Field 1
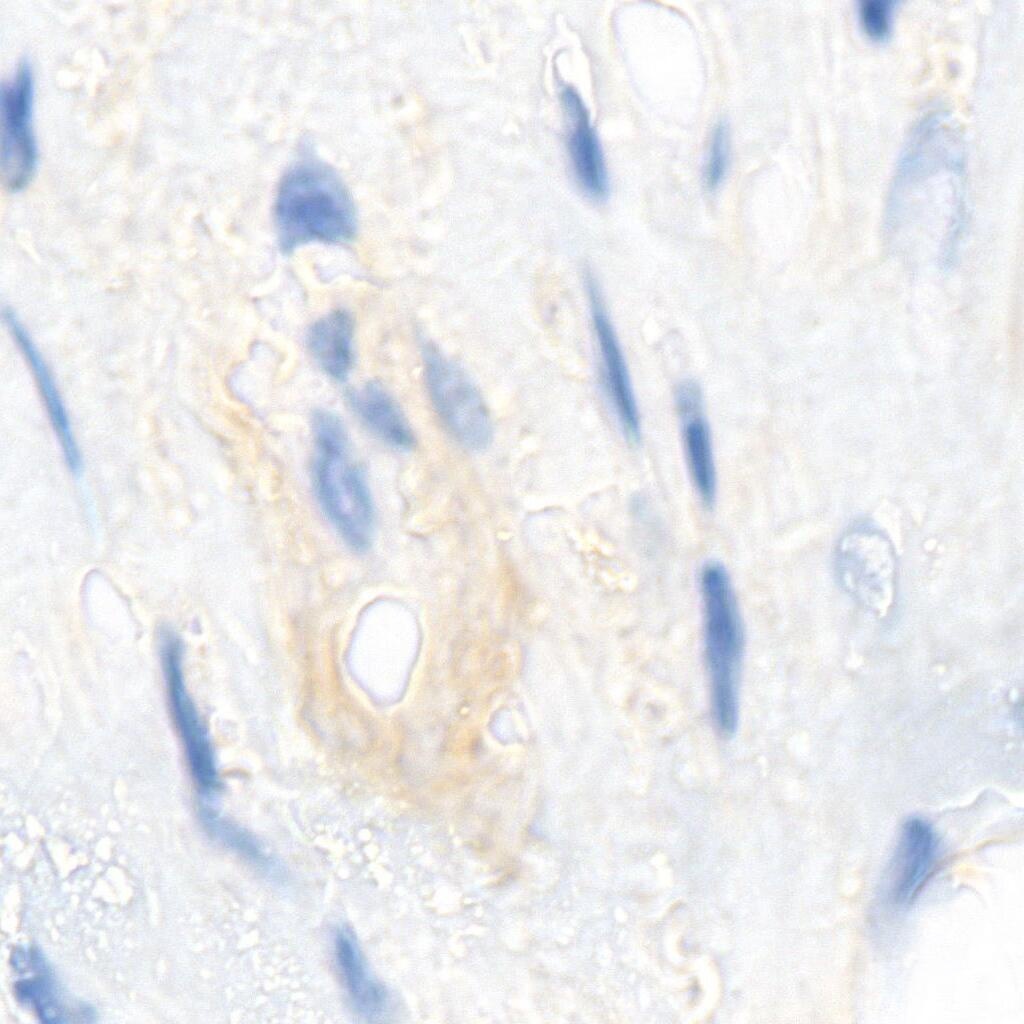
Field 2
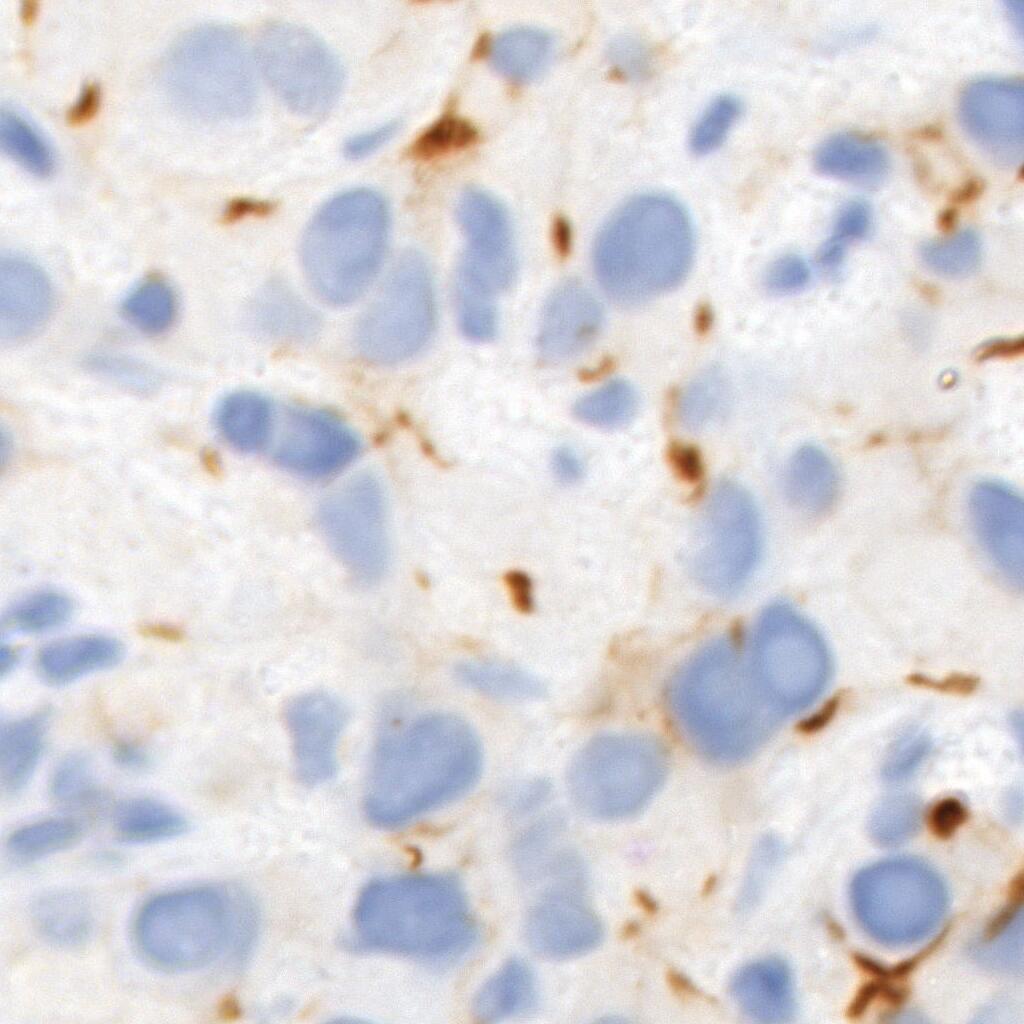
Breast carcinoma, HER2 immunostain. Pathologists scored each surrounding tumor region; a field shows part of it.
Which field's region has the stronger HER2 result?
The region of Field 2 (1+) scores higher than the region of Field 1 (0).
Field 1: negative.
Field 2: negative.